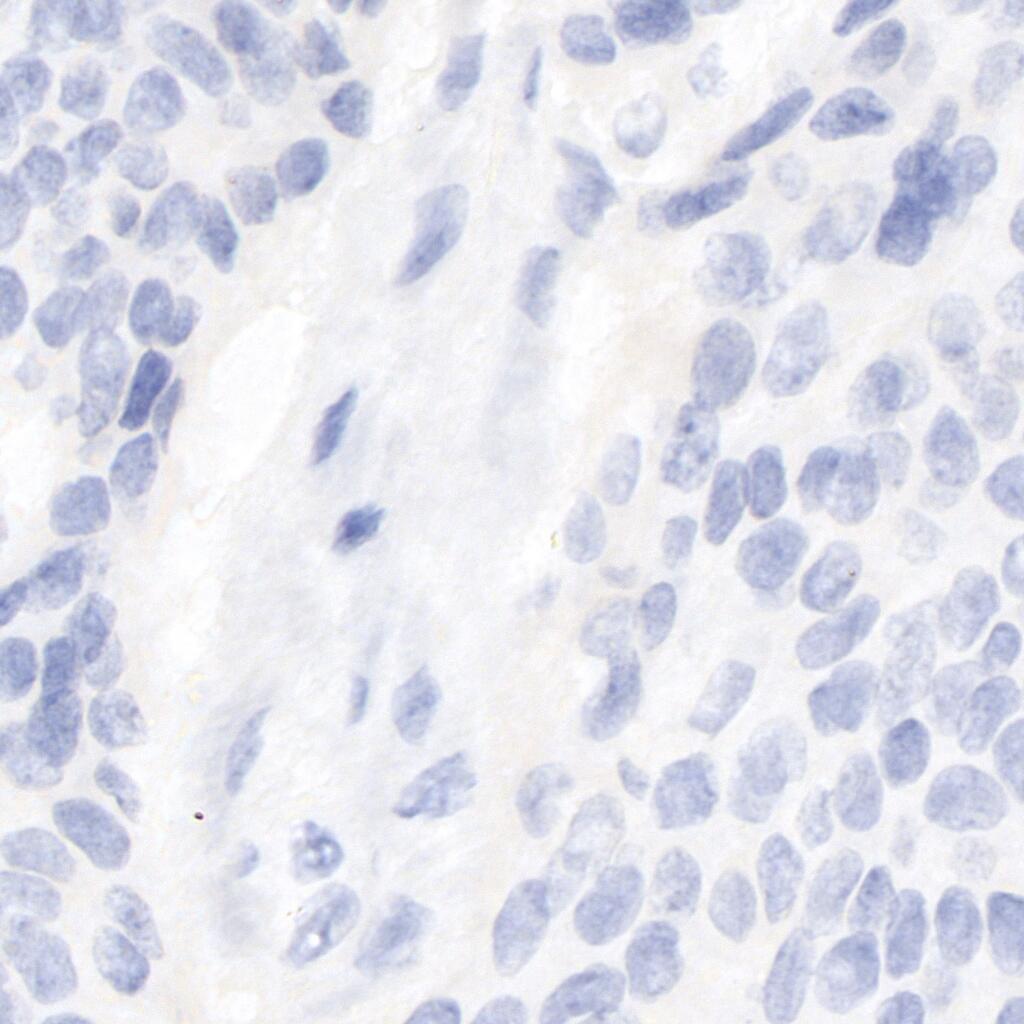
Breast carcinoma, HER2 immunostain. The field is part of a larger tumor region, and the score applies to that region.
The region is negative for HER2 by immunohistochemistry (score 0). One field does not decide a patient's score, which is read over all tumor cells in the specimen.